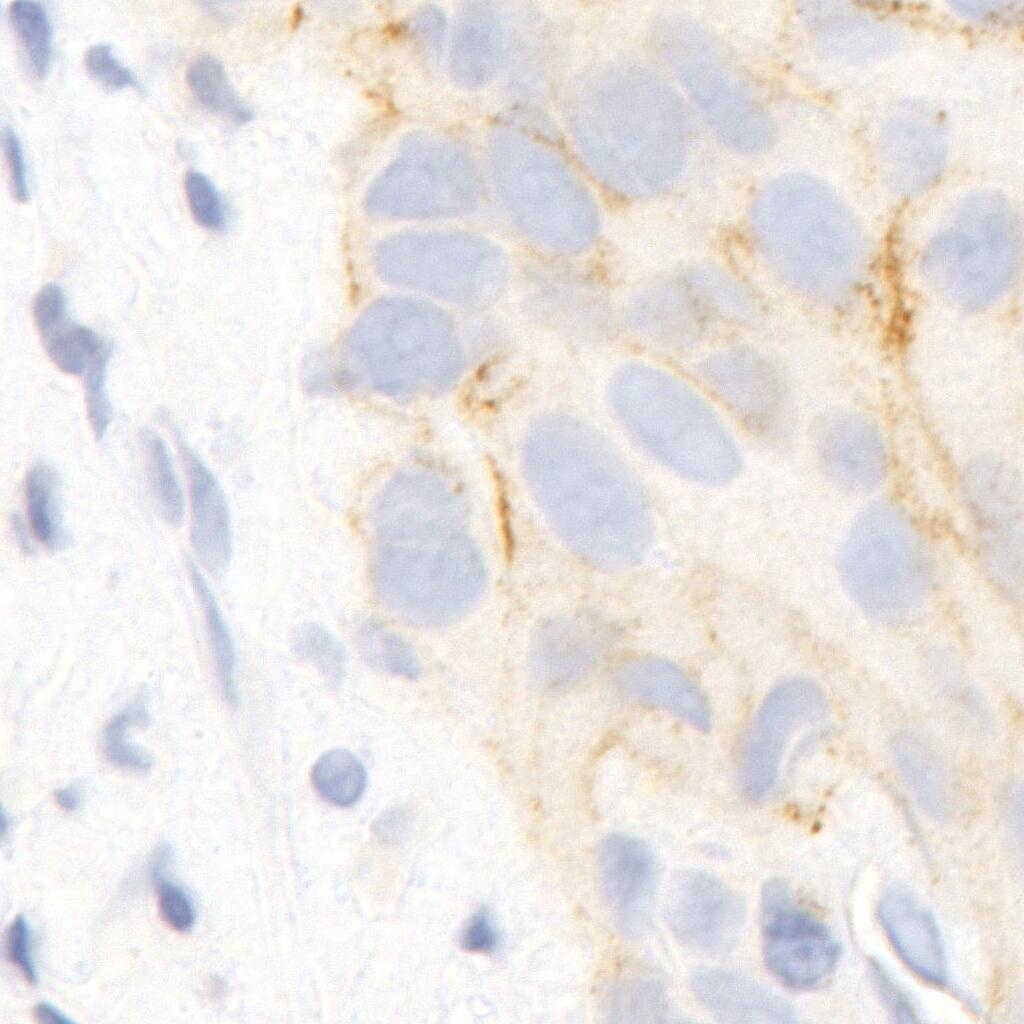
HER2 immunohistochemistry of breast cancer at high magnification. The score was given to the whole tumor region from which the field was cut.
The region scores 1+, which is negative.